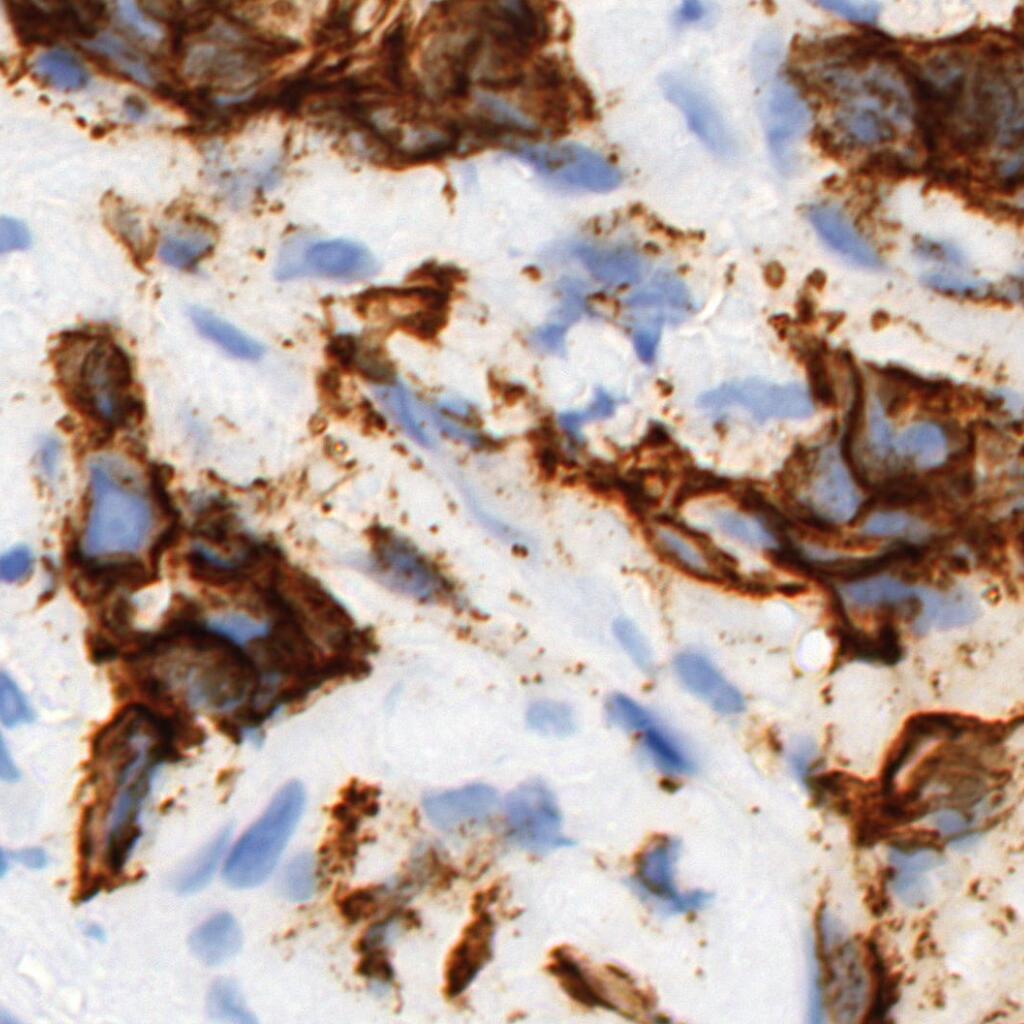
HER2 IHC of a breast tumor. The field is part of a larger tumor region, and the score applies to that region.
The region scores 3+, a score defined as intense, complete circumferential membrane staining in over 10% of tumor cells. The result is positive.